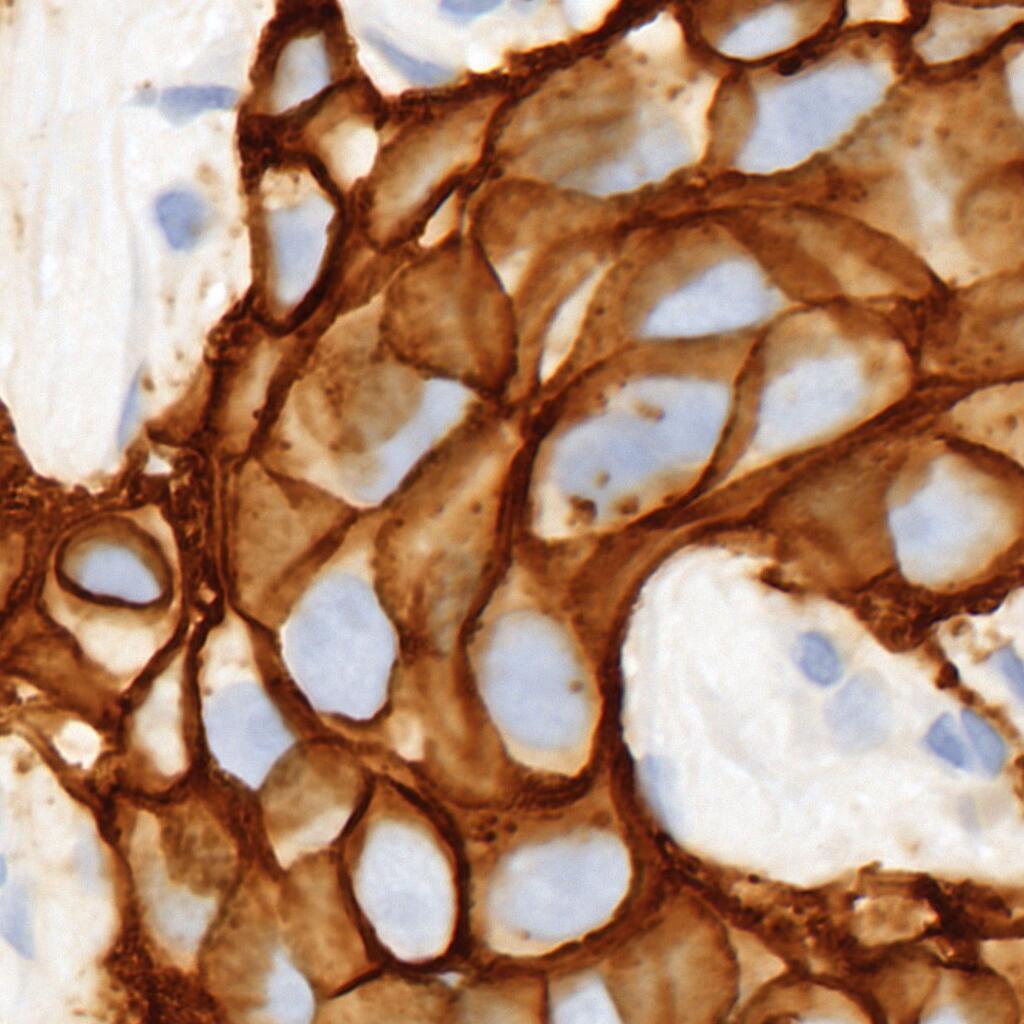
Breast carcinoma, HER2 immunostain.
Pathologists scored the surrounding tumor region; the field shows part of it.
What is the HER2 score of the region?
Region's HER2 IHC score: 3+, positive.